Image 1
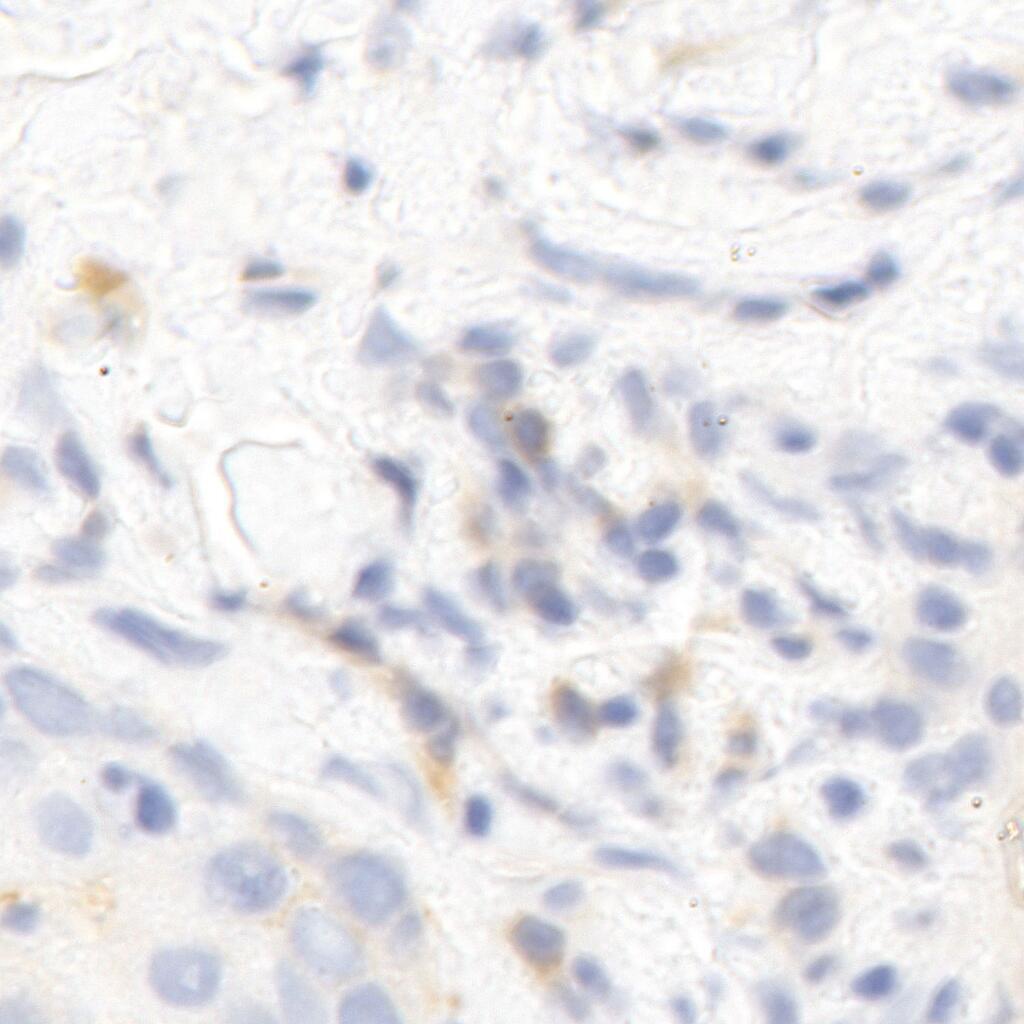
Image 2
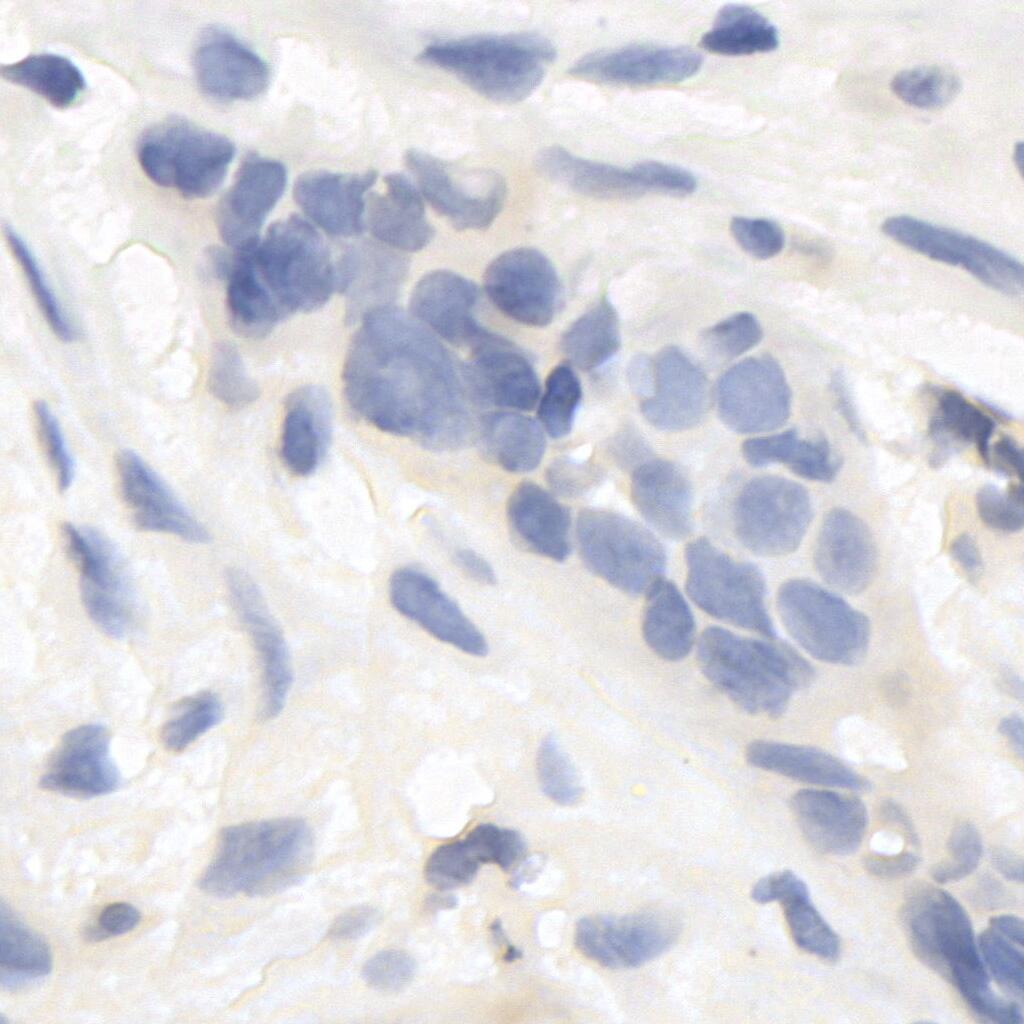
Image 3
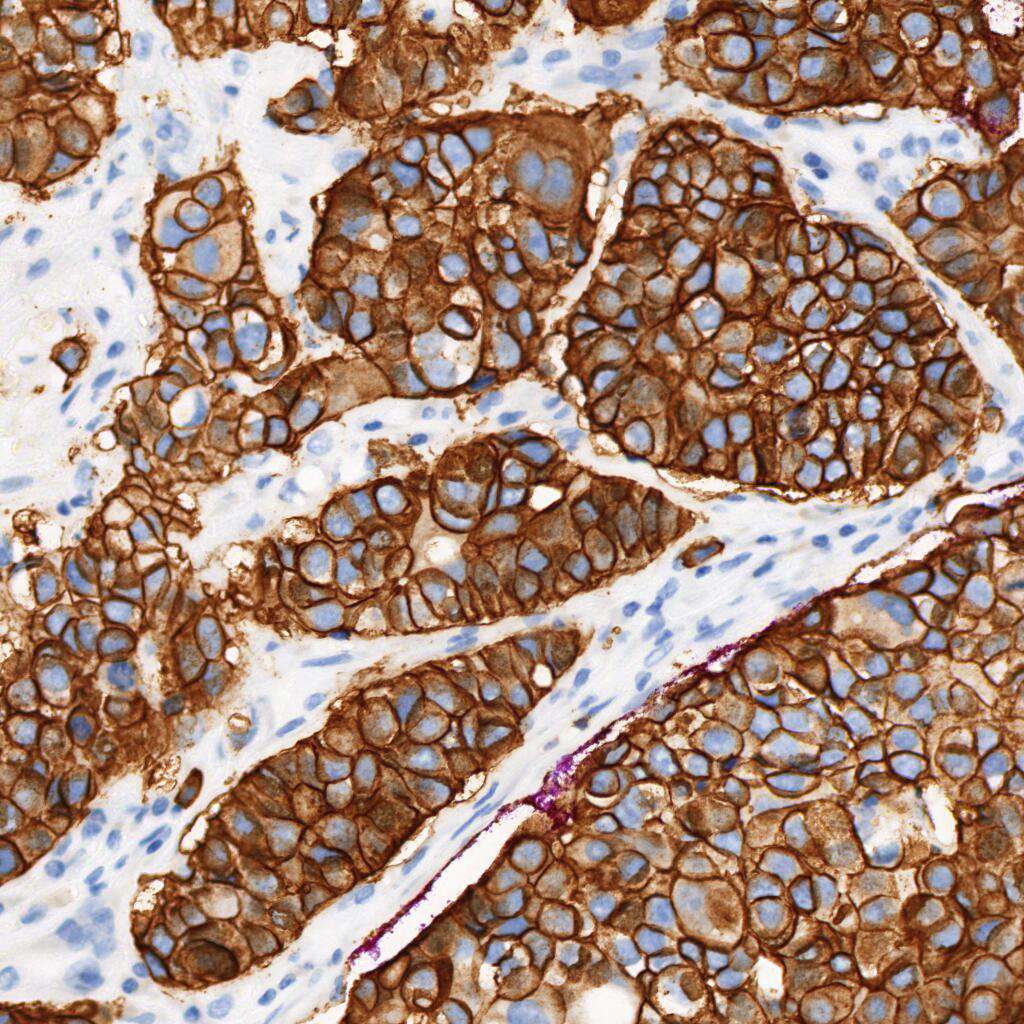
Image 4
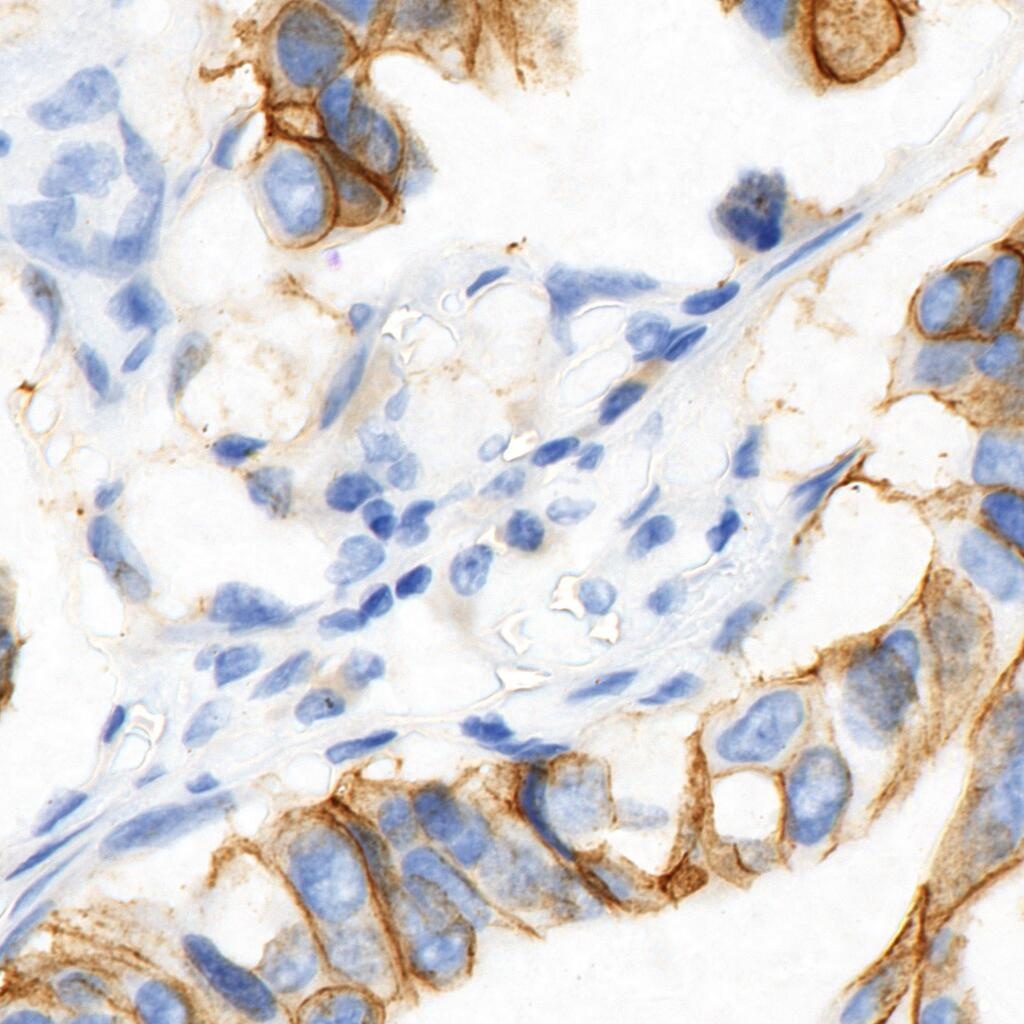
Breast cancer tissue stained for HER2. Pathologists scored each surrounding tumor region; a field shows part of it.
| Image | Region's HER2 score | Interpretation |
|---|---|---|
| 1 | 0 | negative |
| 2 | 0 | negative |
| 3 | 3+ | positive |
| 4 | 2+ | equivocal |